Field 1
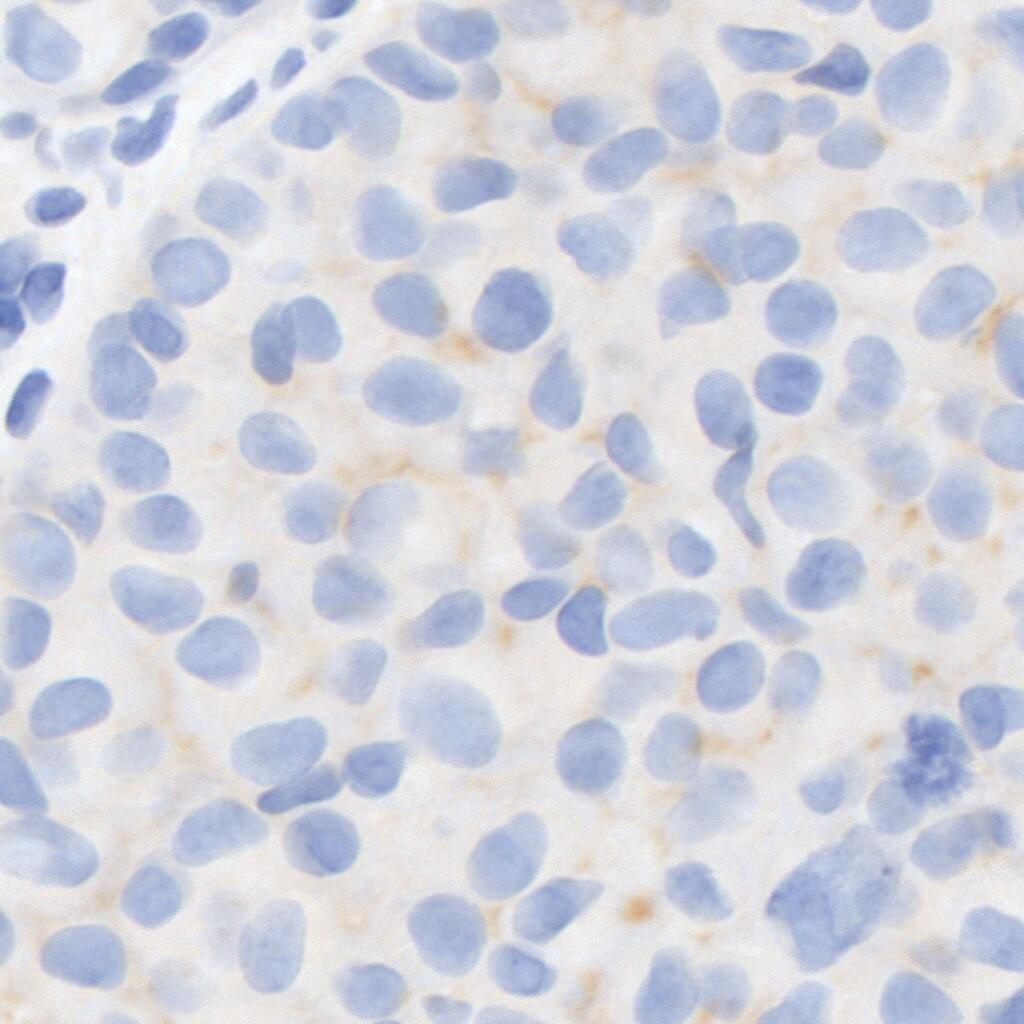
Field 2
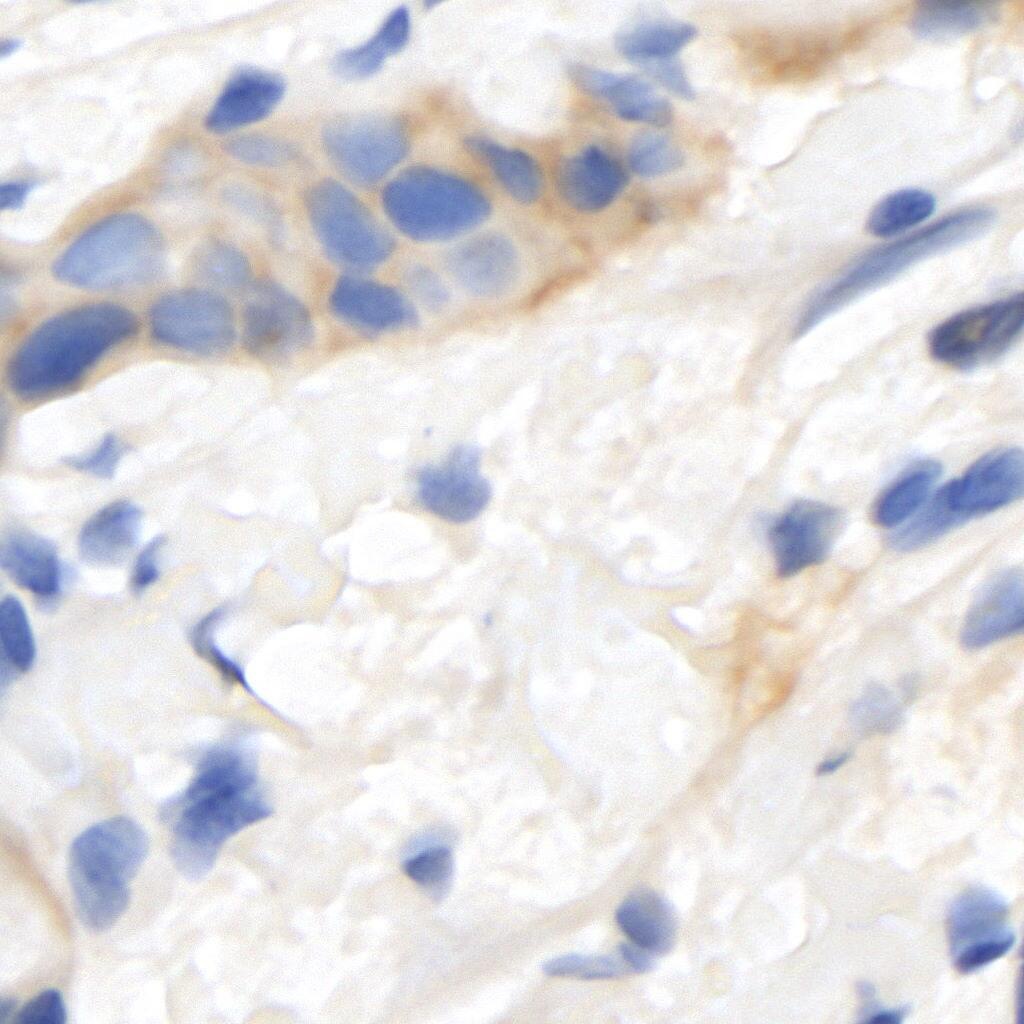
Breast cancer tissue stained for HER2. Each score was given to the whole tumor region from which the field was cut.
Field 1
{"region_her2_score": "0", "interpretation": "negative"}
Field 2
{"region_her2_ihc_score": "1+", "interpretation": "negative"}